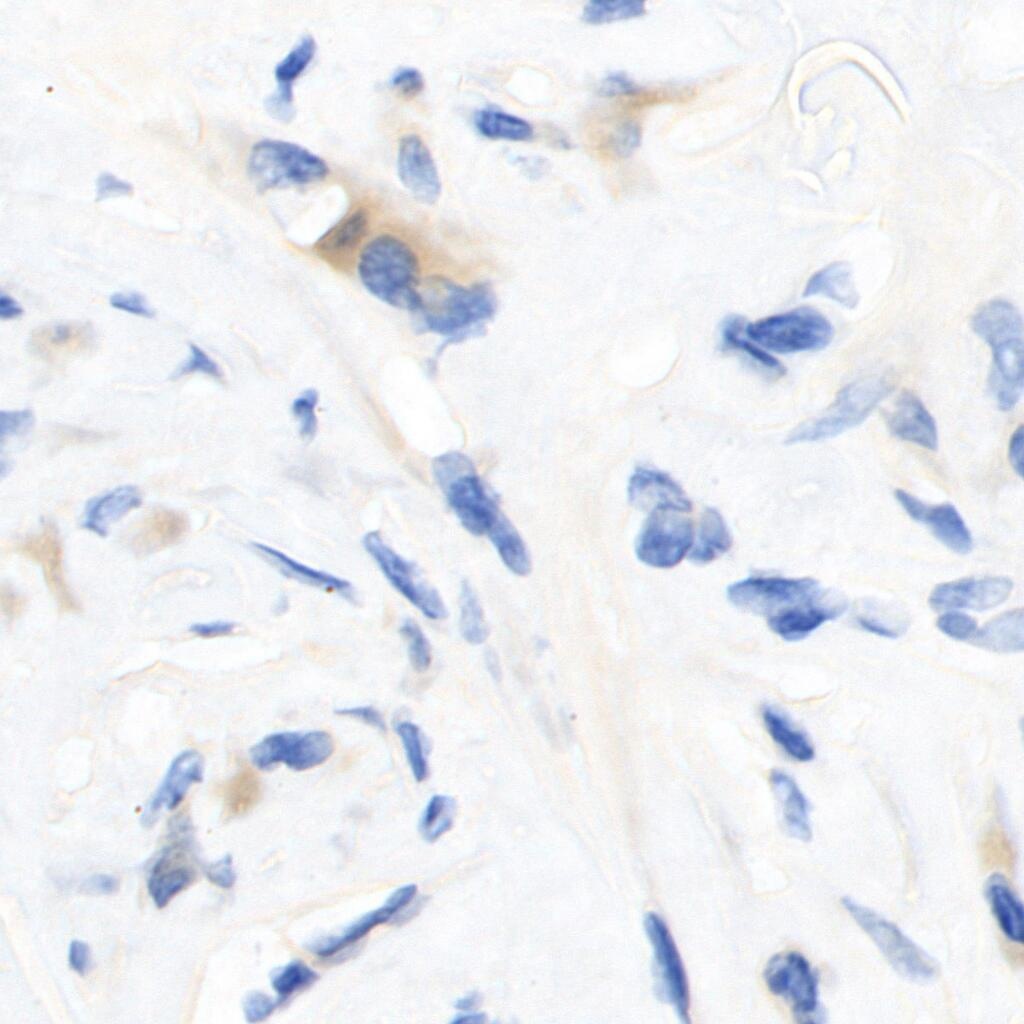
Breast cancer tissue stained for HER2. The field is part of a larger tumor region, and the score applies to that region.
{"region_her2_score": "0", "interpretation": "negative"}